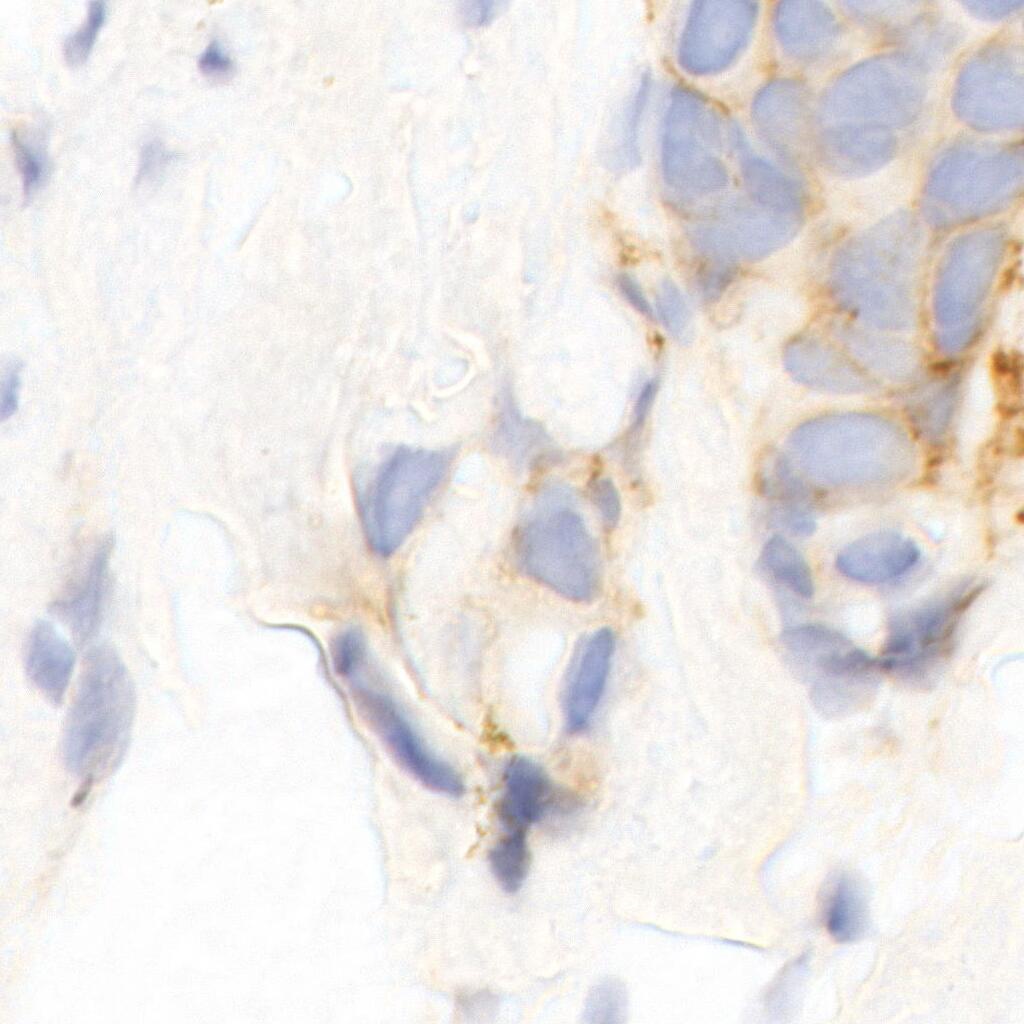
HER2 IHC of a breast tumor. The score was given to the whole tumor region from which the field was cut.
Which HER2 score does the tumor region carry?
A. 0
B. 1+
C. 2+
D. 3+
B. 1+